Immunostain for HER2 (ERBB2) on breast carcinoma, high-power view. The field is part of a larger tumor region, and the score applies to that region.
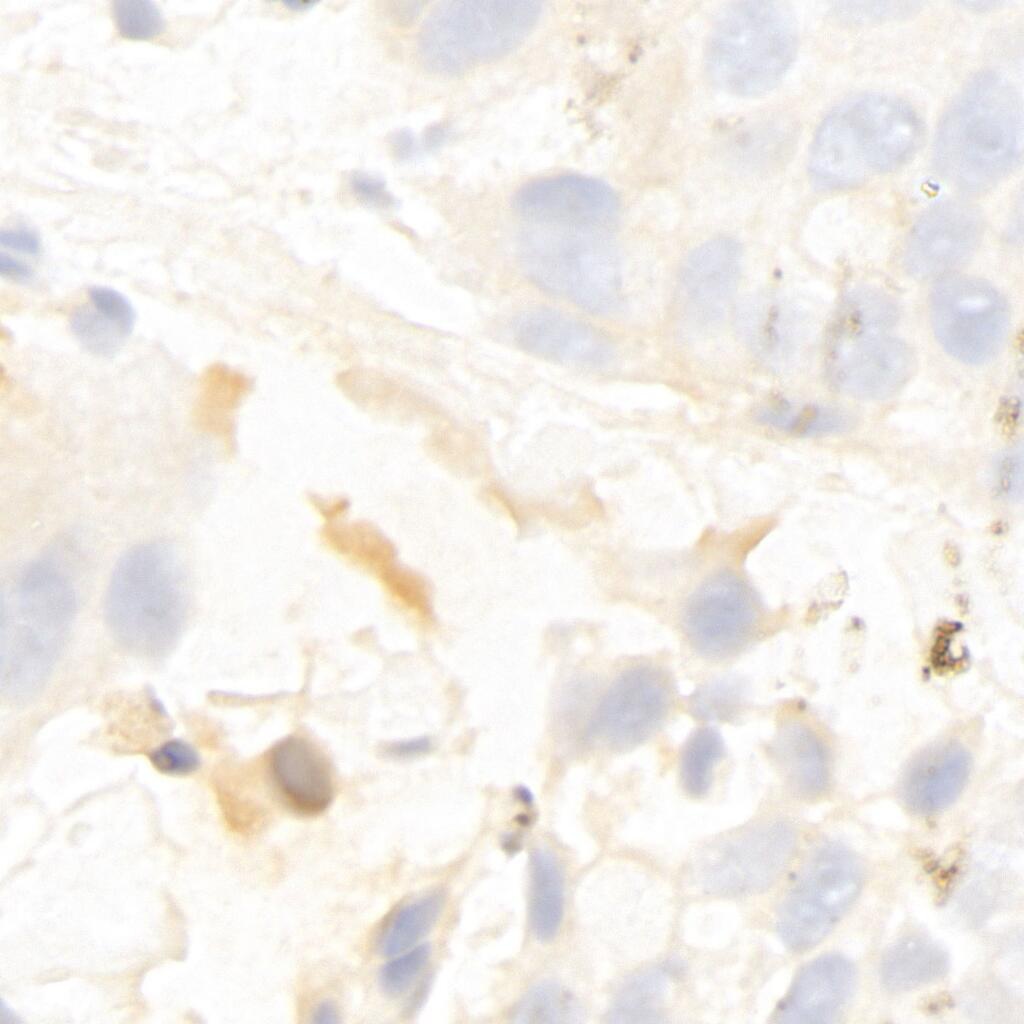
{"region_her2_score": "0", "interpretation": "negative"}